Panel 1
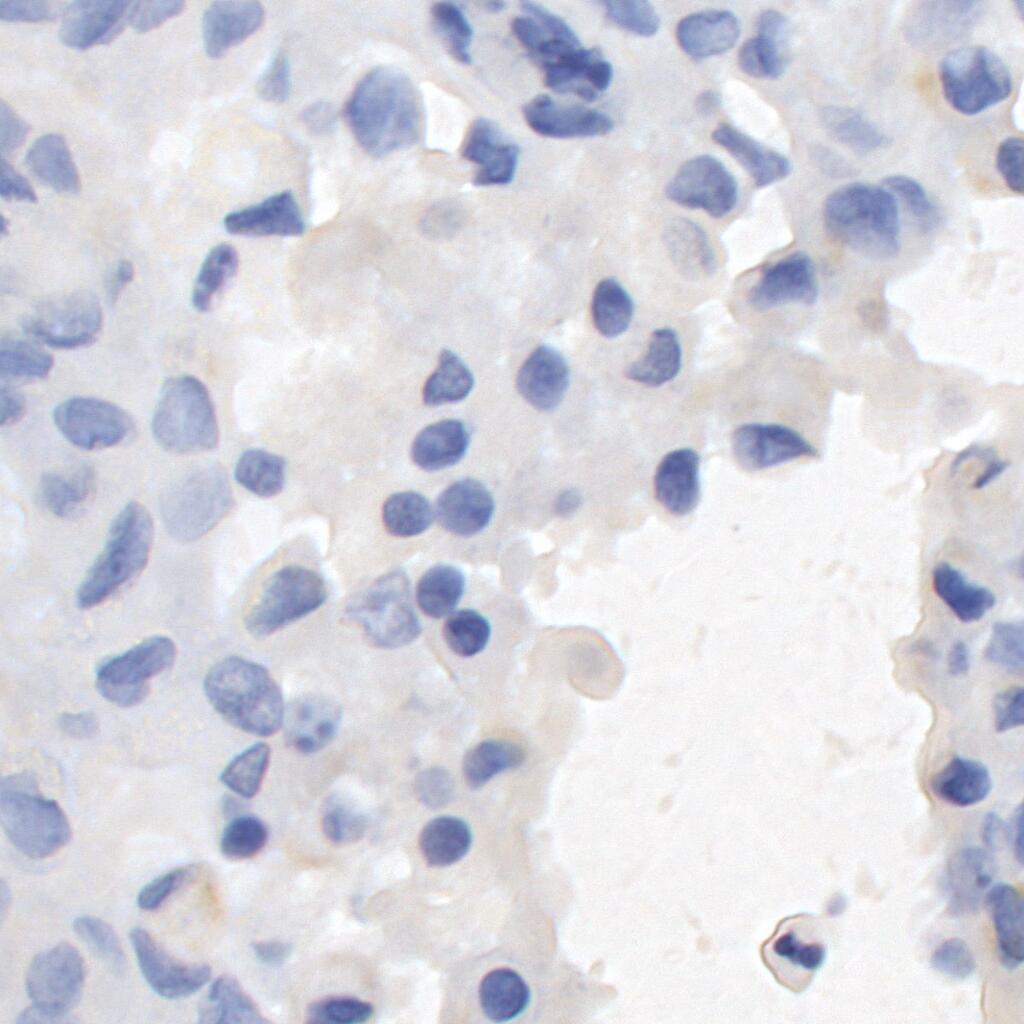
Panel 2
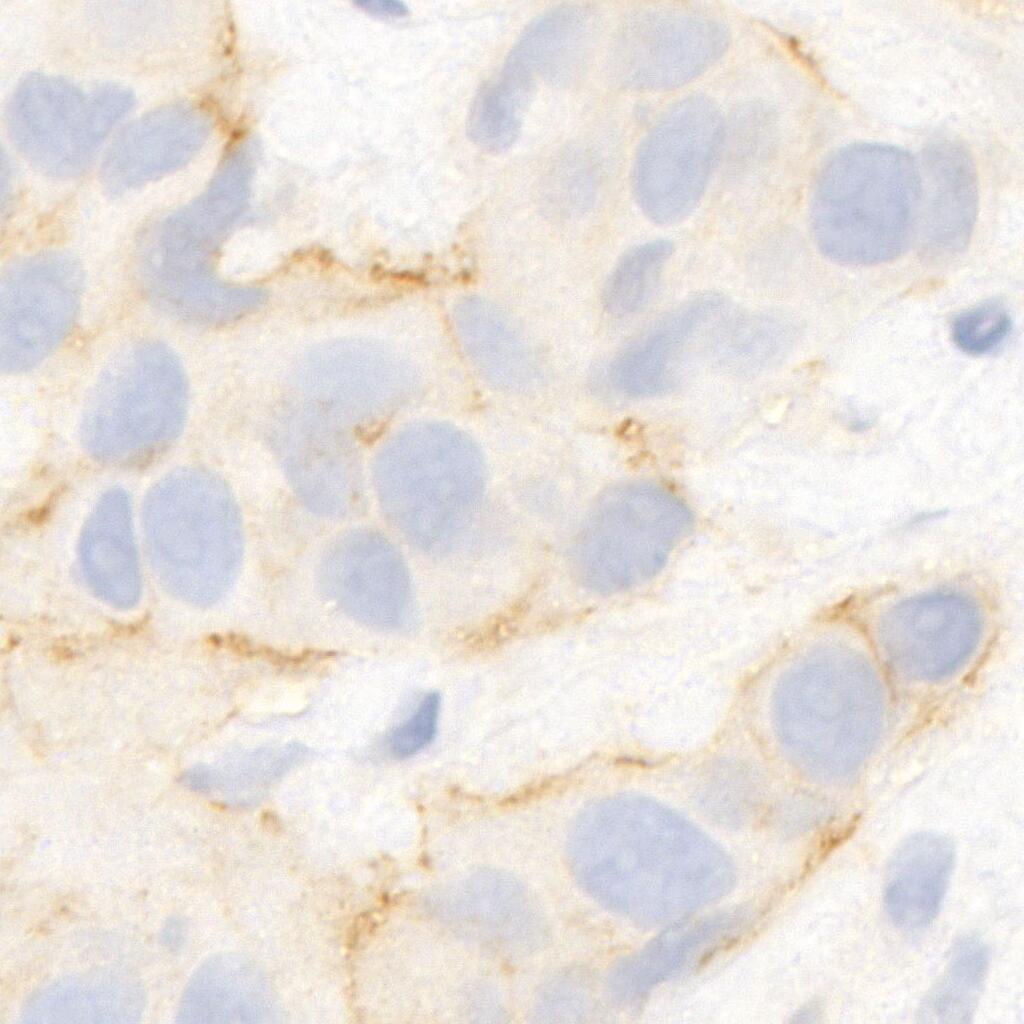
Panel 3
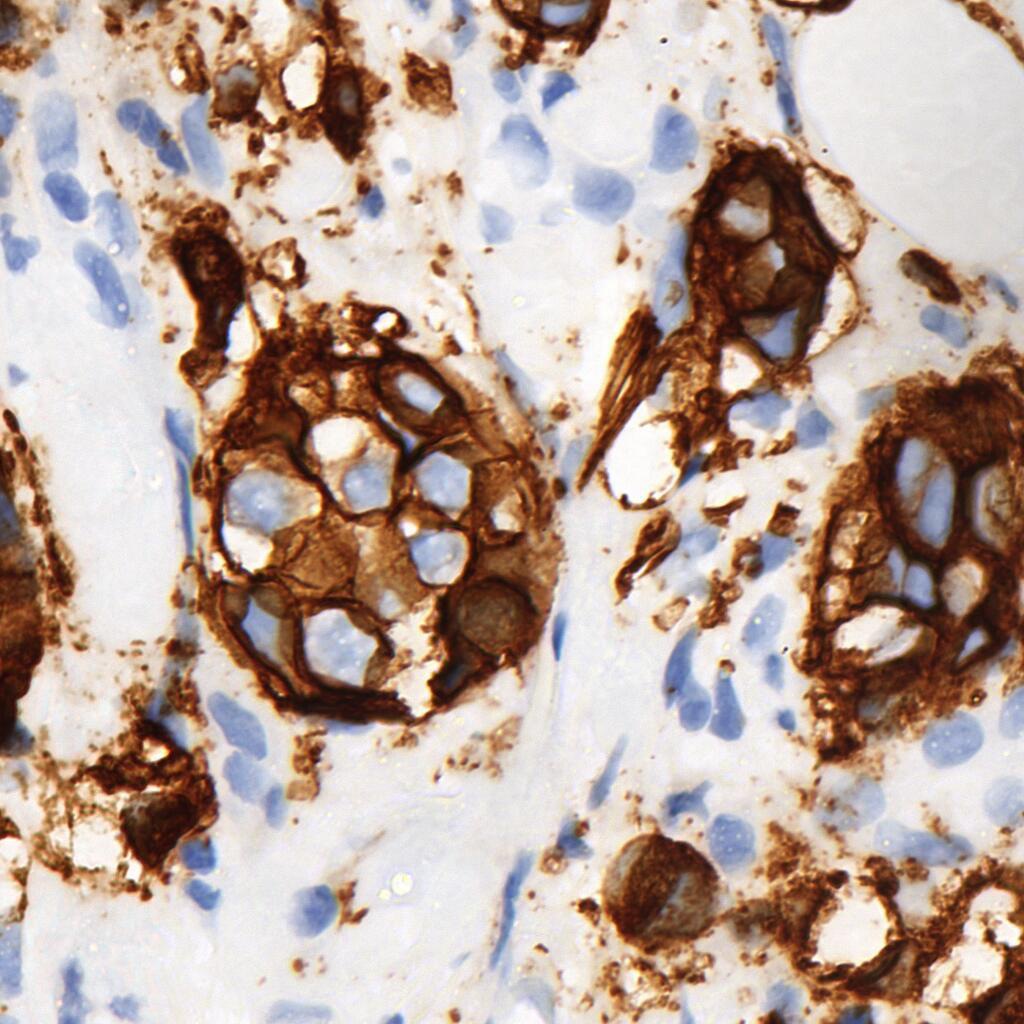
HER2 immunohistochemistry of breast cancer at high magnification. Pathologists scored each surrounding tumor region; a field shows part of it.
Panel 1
HER2 score of the region: 0 (negative).
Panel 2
HER2 score of the region: 1+, negative. This score means faint or weak, incomplete membrane staining.
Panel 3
HER2 score of the region: 3+, positive. This score means intense, complete circumferential membrane staining in over 10% of tumor cells.